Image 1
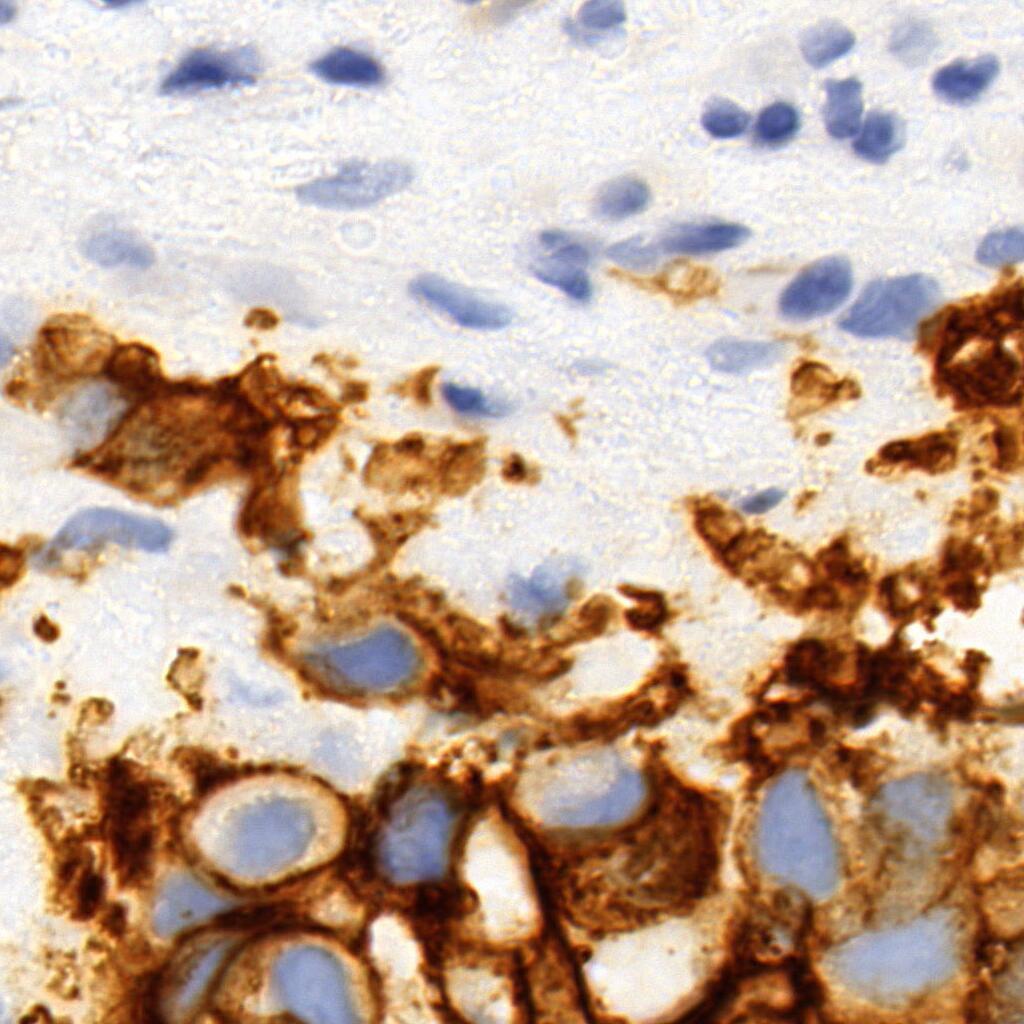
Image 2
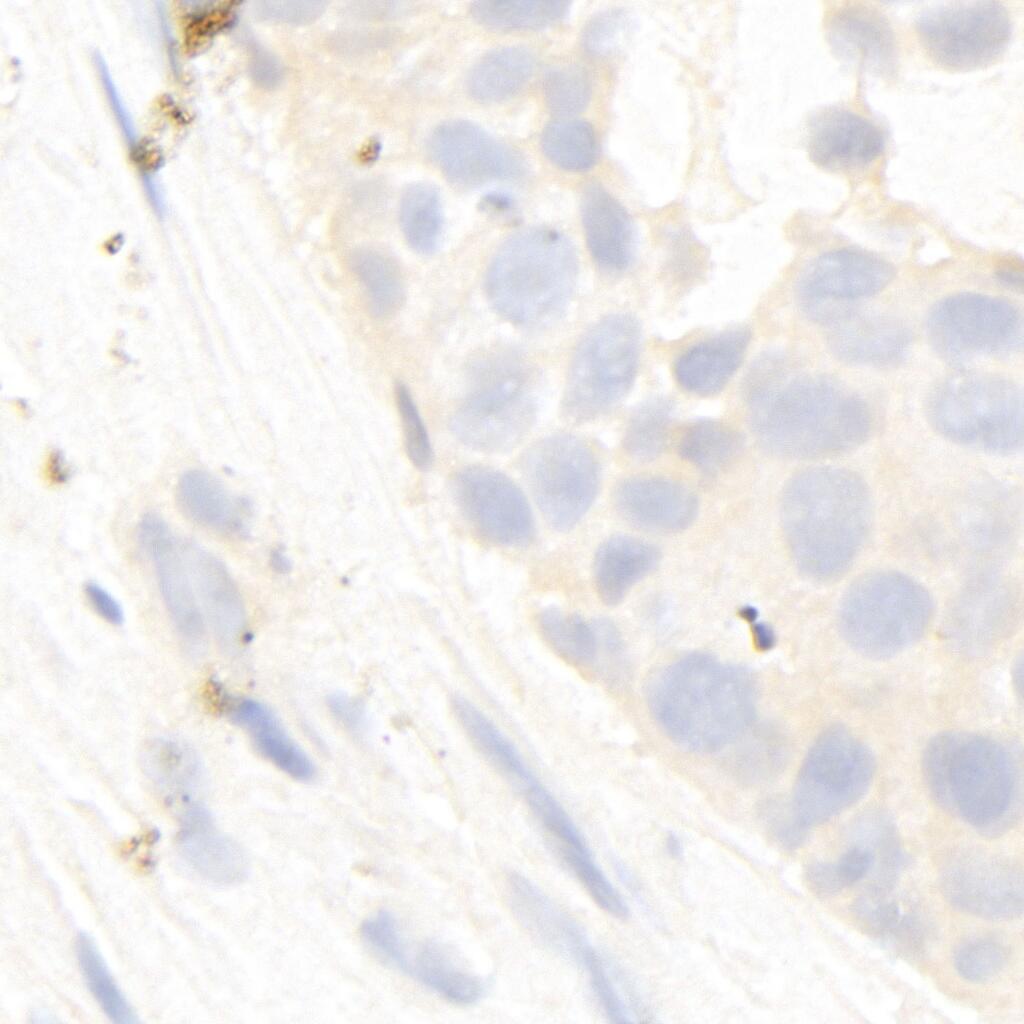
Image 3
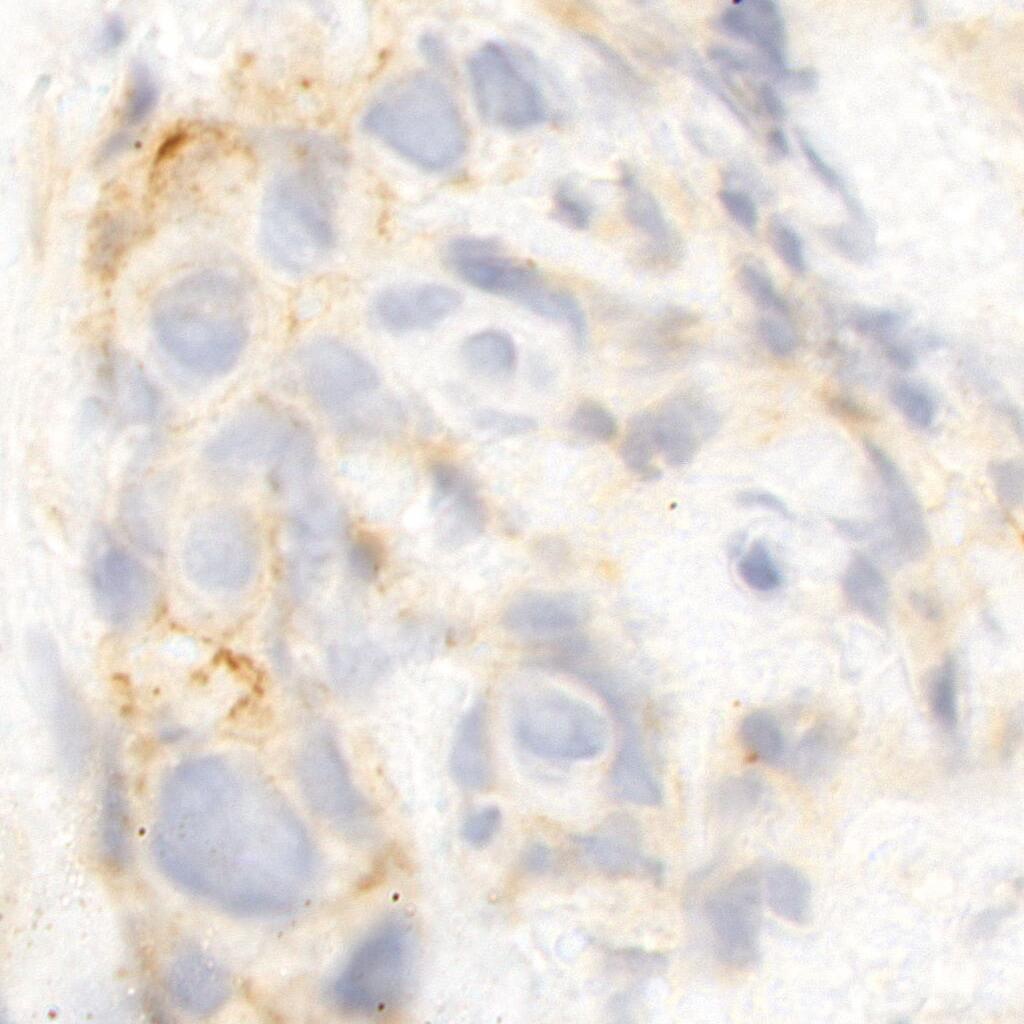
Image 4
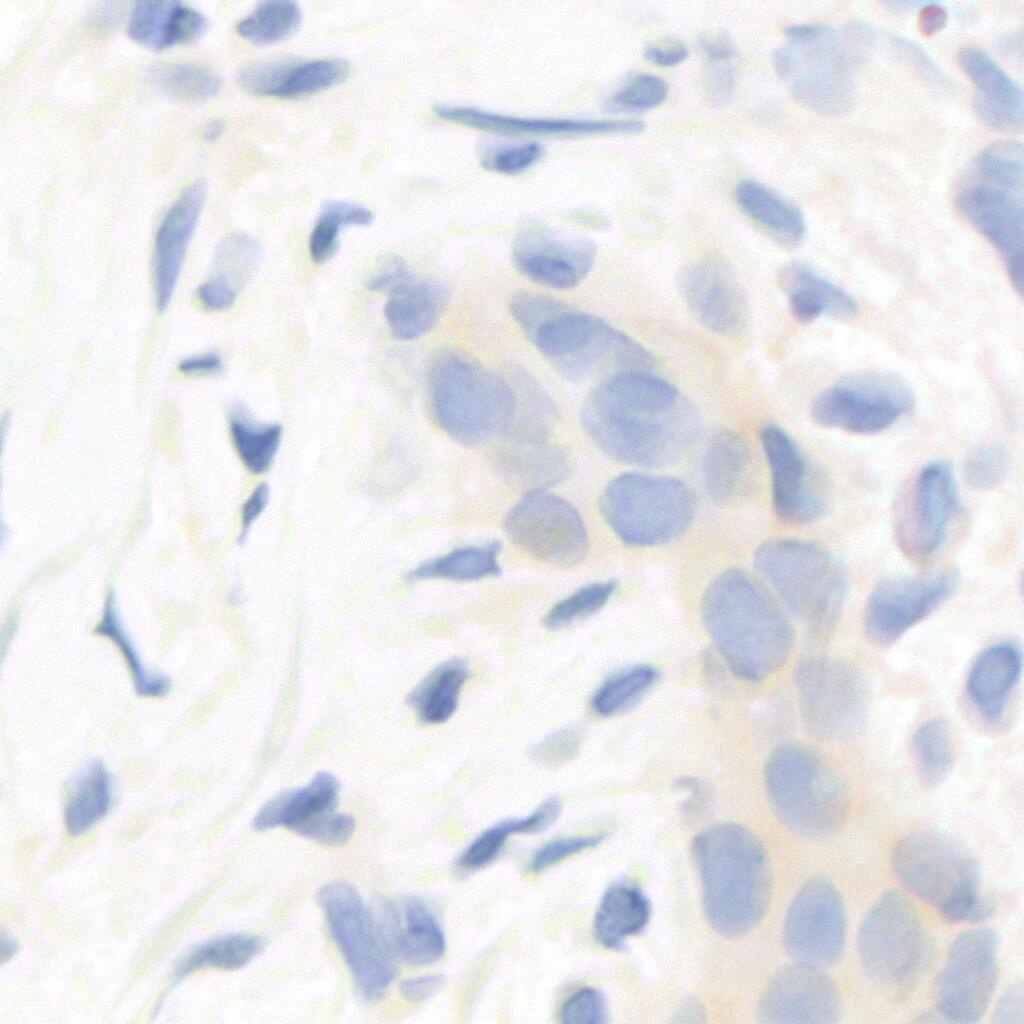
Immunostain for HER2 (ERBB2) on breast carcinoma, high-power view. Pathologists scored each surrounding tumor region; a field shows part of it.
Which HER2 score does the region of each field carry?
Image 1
IHC score of the tumor region: 3+, positive. This score means strong, complete circumferential membrane staining in more than 10% of tumor cells.
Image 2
The region is negative for HER2 by immunohistochemistry (score 0).
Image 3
The region scores 1+, a score defined as faint or weak, incomplete membrane staining. The result is negative.
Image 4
The region scores 0, which is negative.